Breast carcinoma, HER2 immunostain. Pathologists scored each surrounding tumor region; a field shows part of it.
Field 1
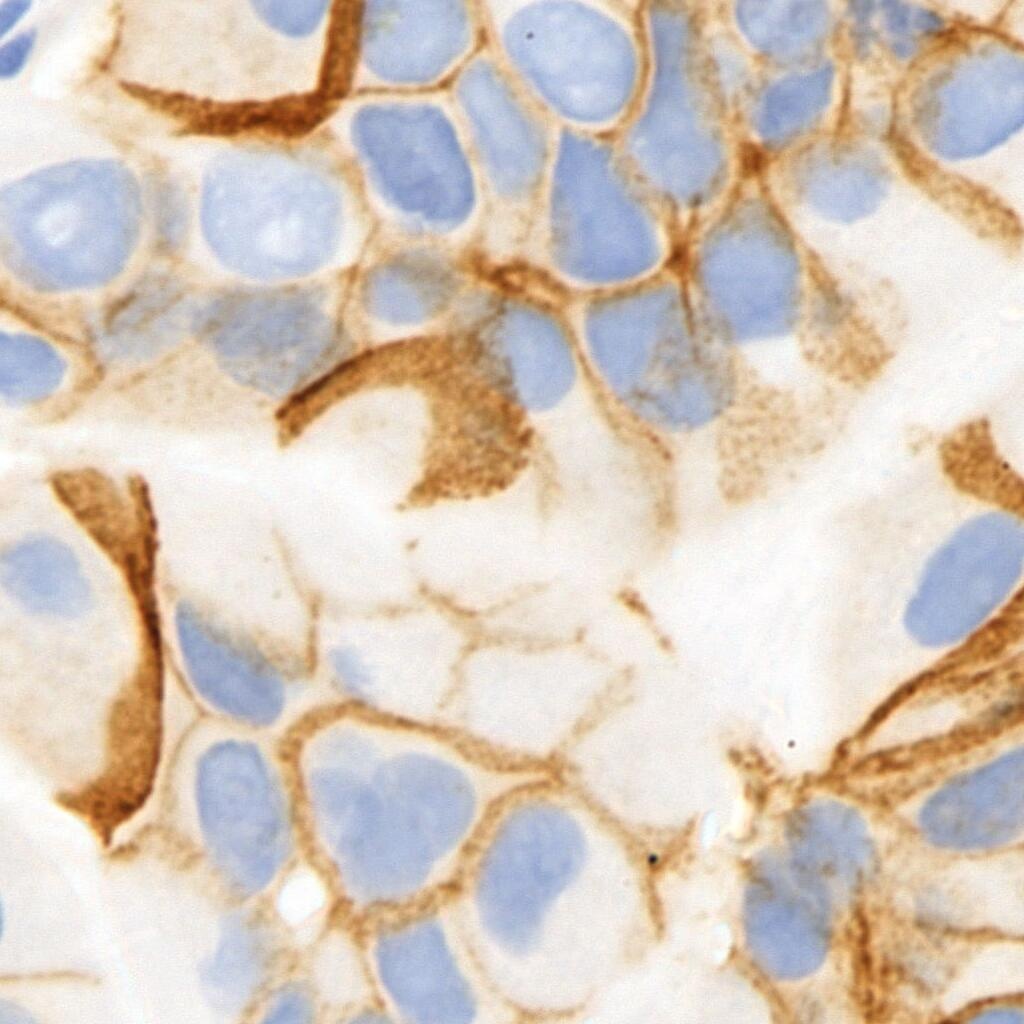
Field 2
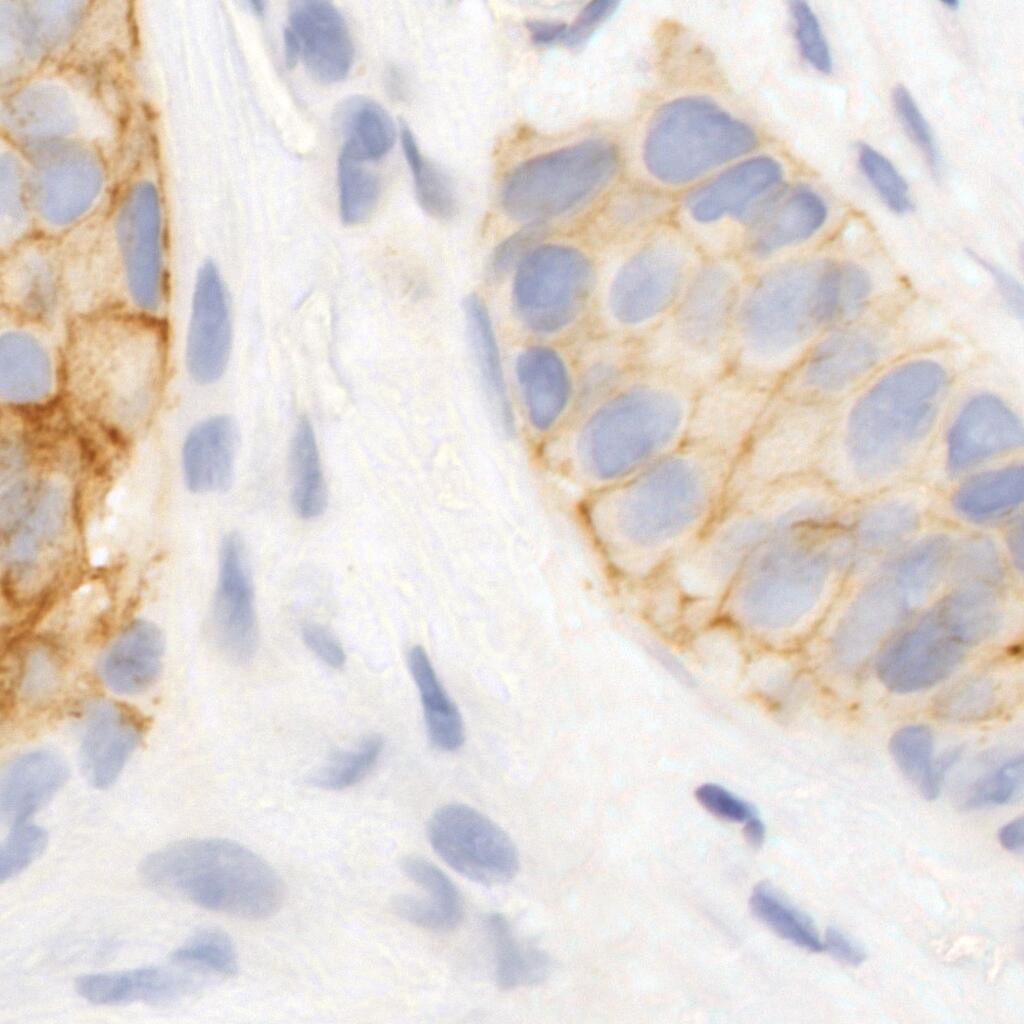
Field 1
The region is equivocal for HER2 by immunohistochemistry (score 2+).
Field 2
Region's HER2 IHC score: 1+, negative.